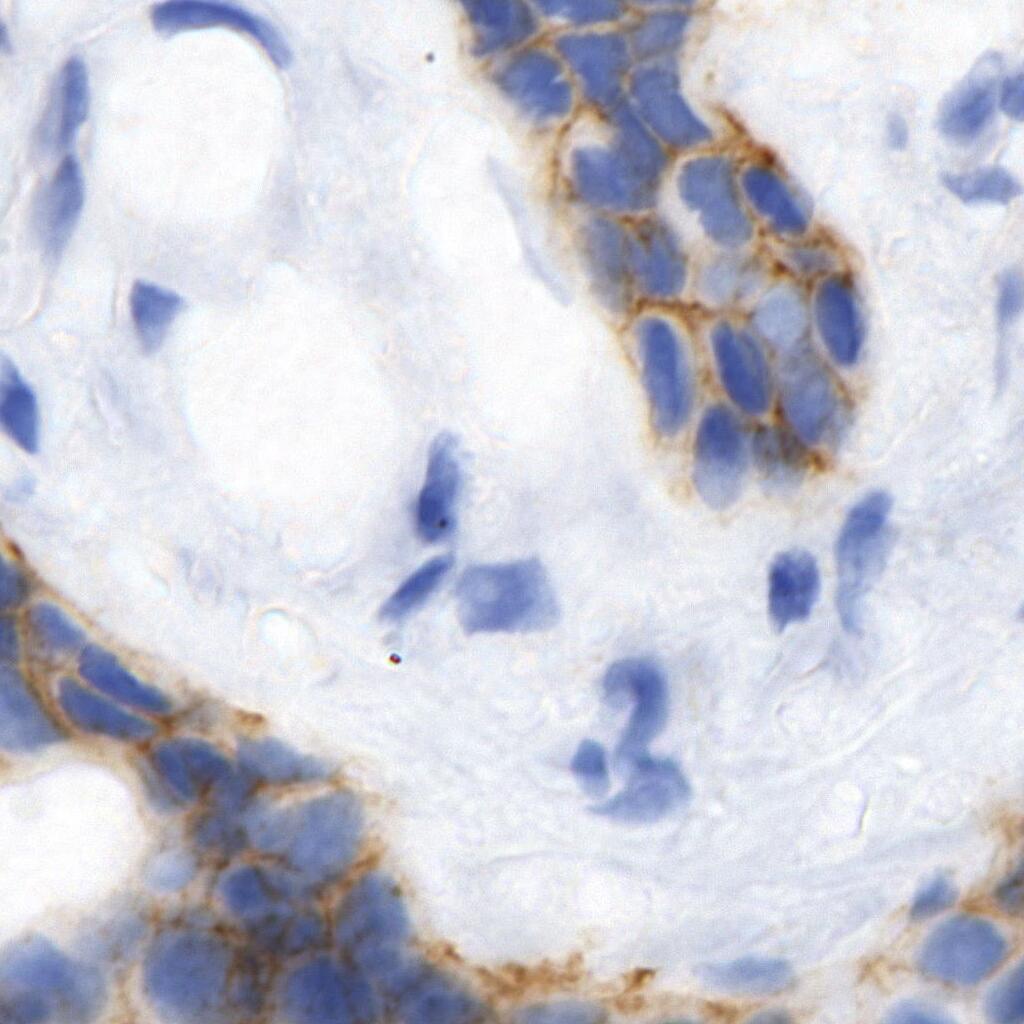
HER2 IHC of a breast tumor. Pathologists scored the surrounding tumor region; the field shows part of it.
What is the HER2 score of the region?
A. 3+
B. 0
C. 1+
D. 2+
C. 1+